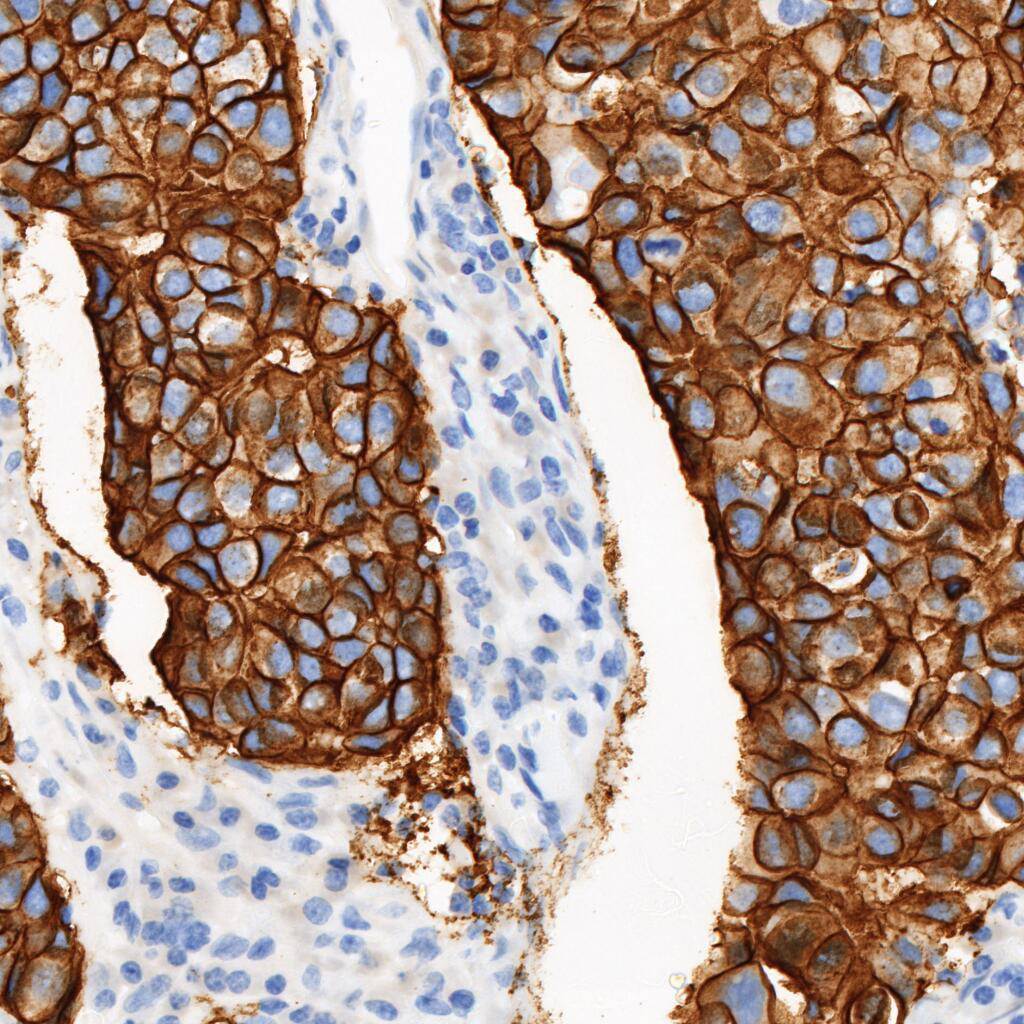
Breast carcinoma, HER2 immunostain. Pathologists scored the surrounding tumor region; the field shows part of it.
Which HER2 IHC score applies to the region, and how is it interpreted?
The region is positive for HER2 by immunohistochemistry (score 3+).